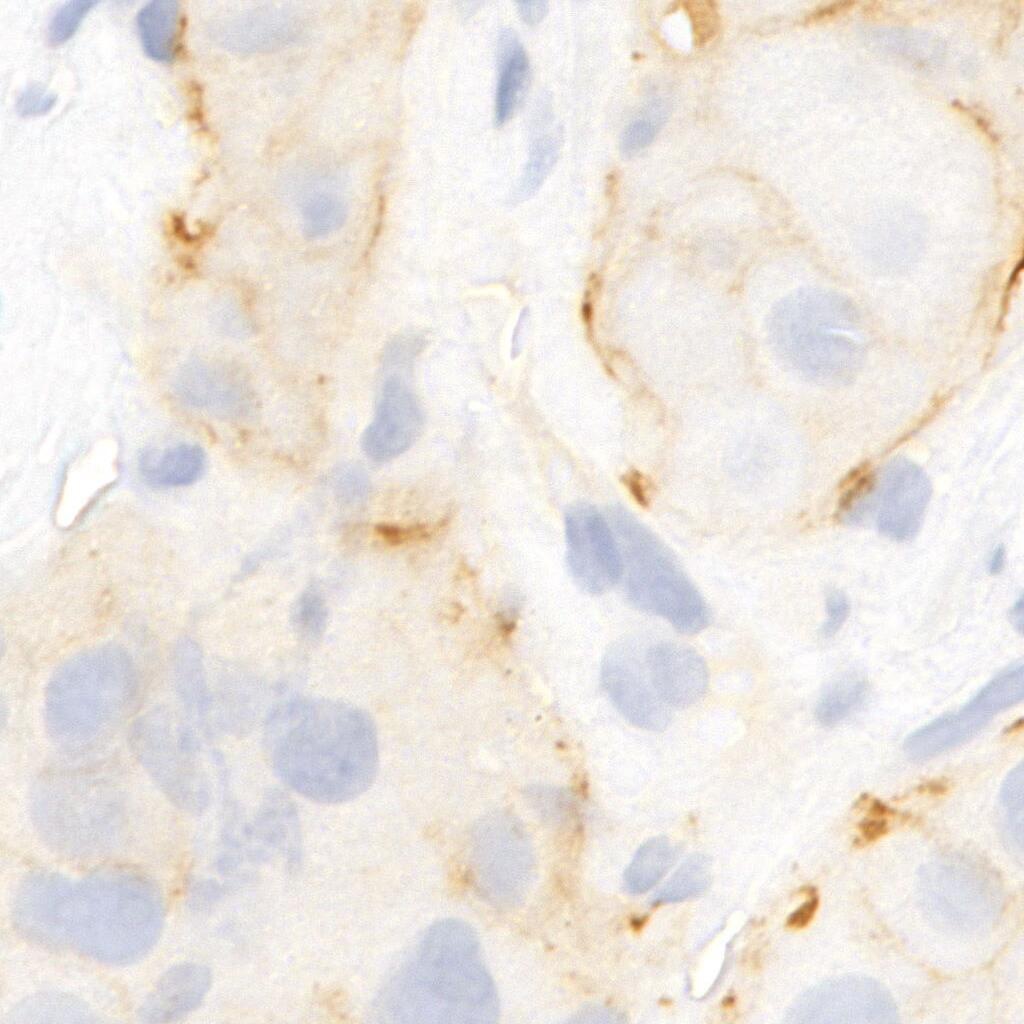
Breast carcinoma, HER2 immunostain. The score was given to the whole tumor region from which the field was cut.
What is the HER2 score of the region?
The region scores 1+, which is negative.